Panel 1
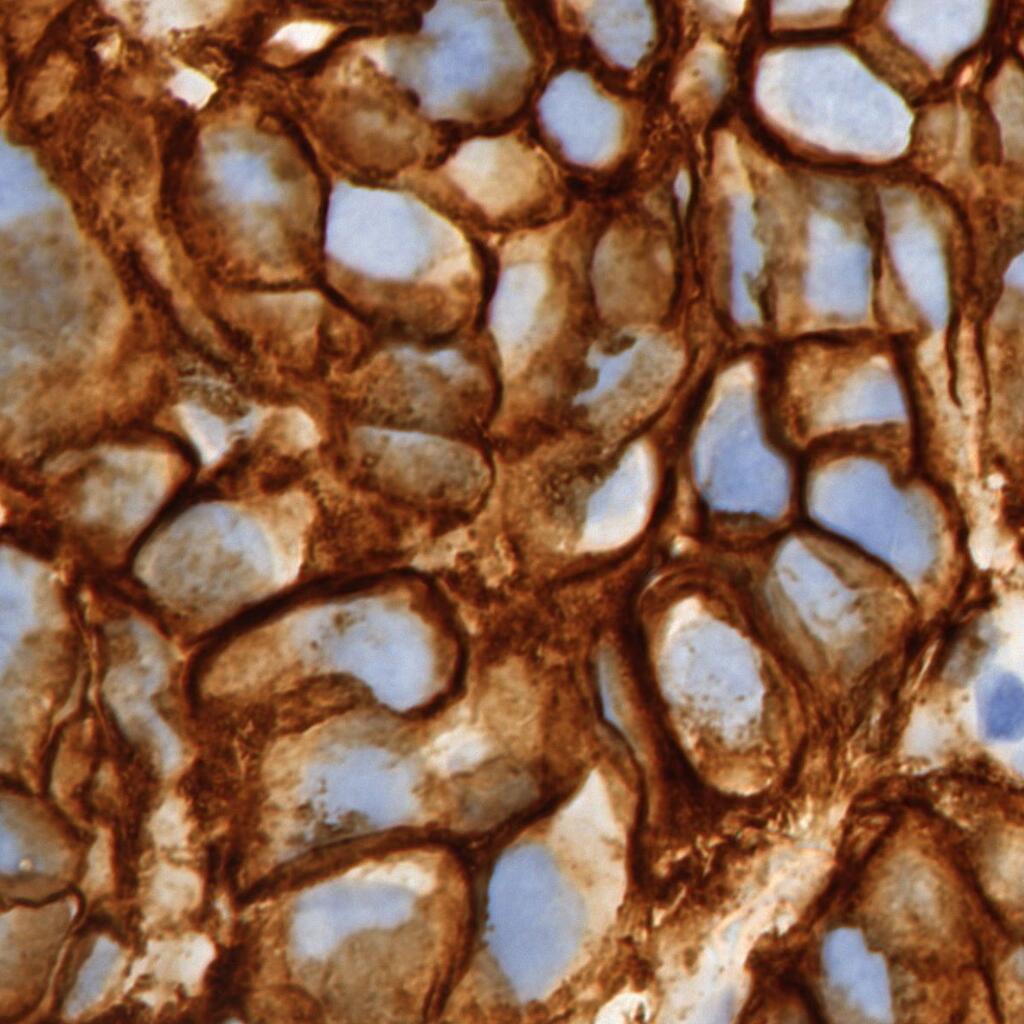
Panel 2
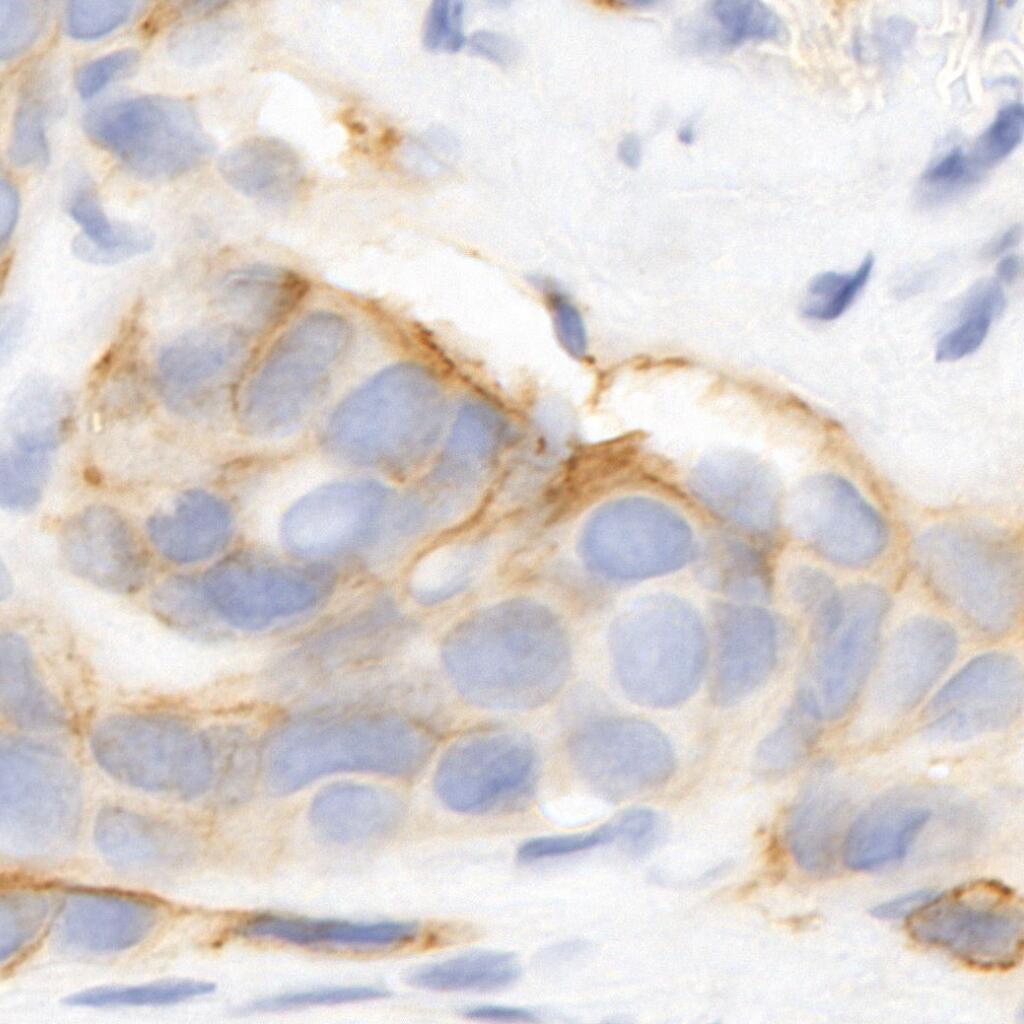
HER2 immunohistochemistry of breast cancer at high magnification.
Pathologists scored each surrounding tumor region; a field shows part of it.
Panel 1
IHC score of the tumor region: 3+ (positive). One field does not decide a patient's score, which is read over all tumor cells in the specimen.
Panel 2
IHC score of the tumor region: 1+ (negative).